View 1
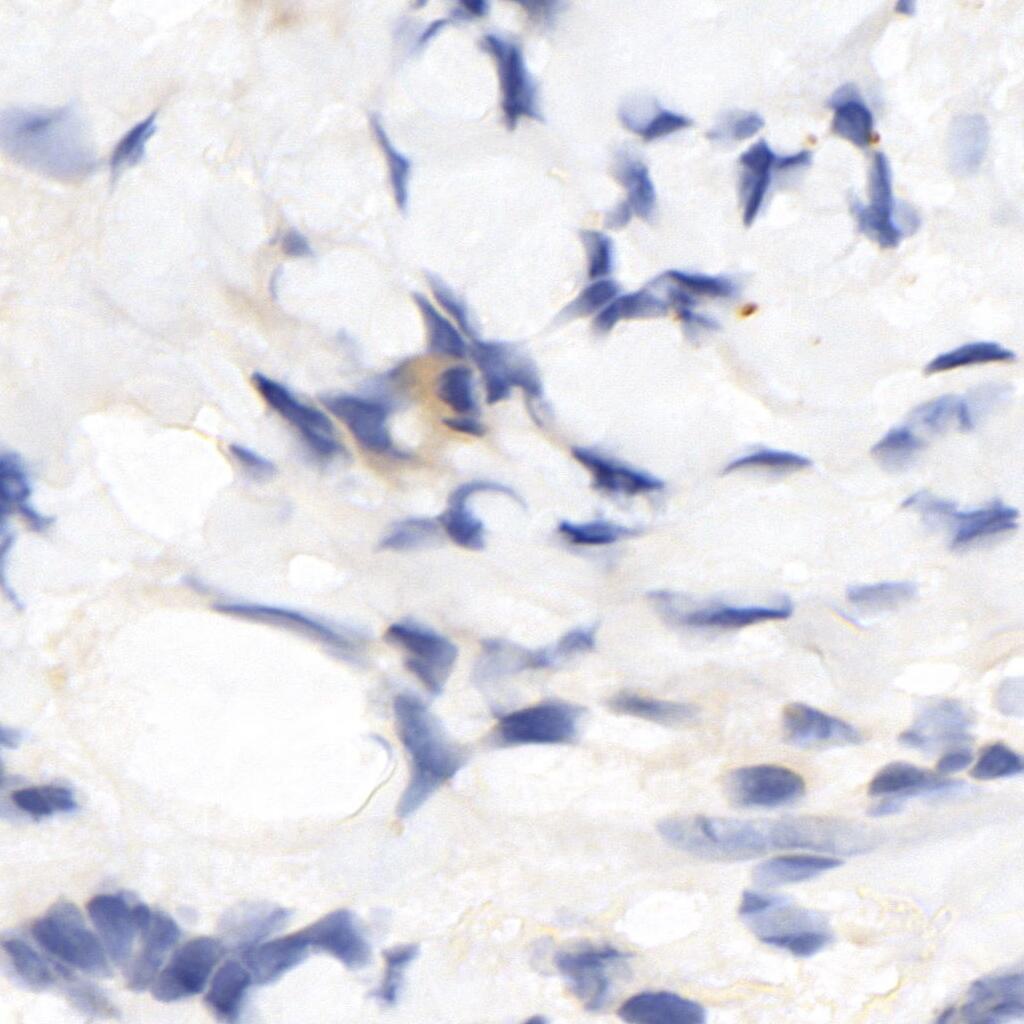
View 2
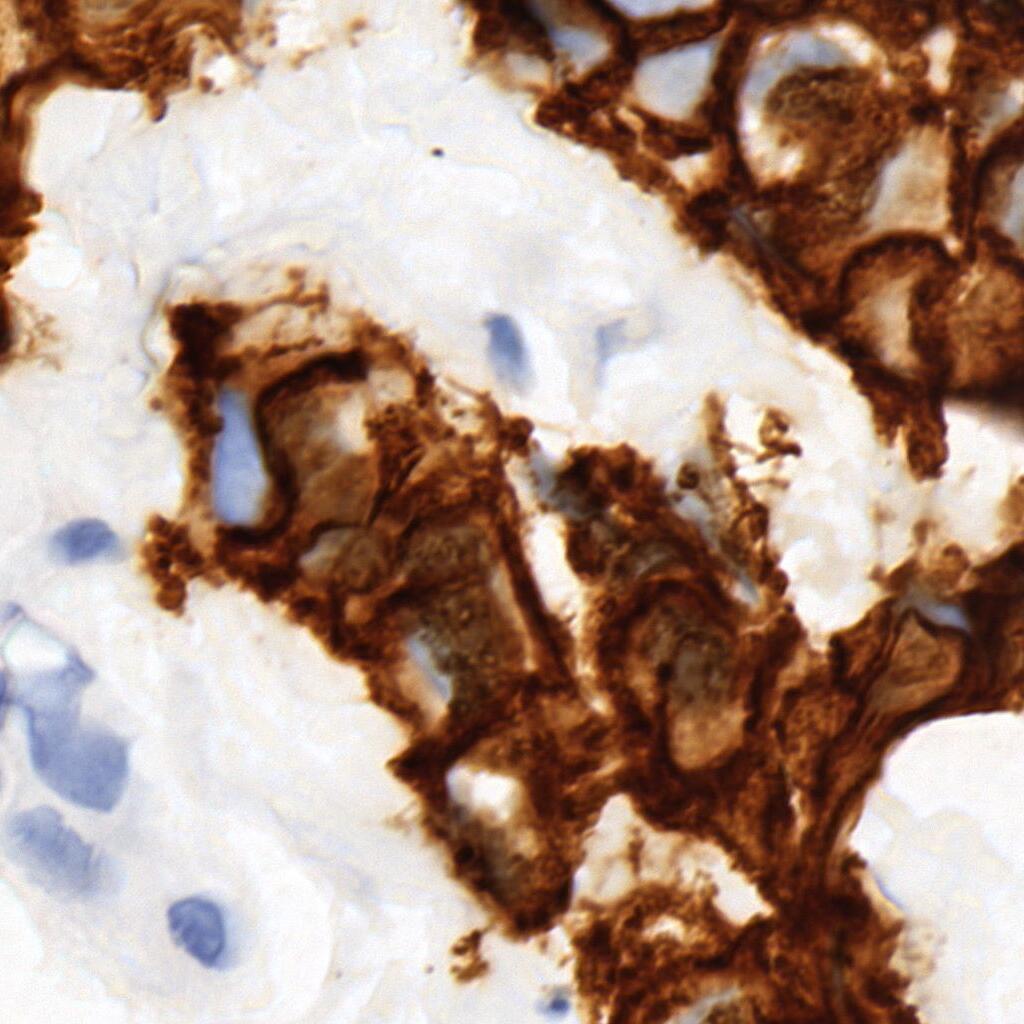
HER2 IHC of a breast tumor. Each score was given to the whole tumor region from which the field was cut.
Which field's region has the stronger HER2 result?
The region of View 2 (3+) scores higher than the region of View 1 (0).
View 1: negative.
View 2: positive.